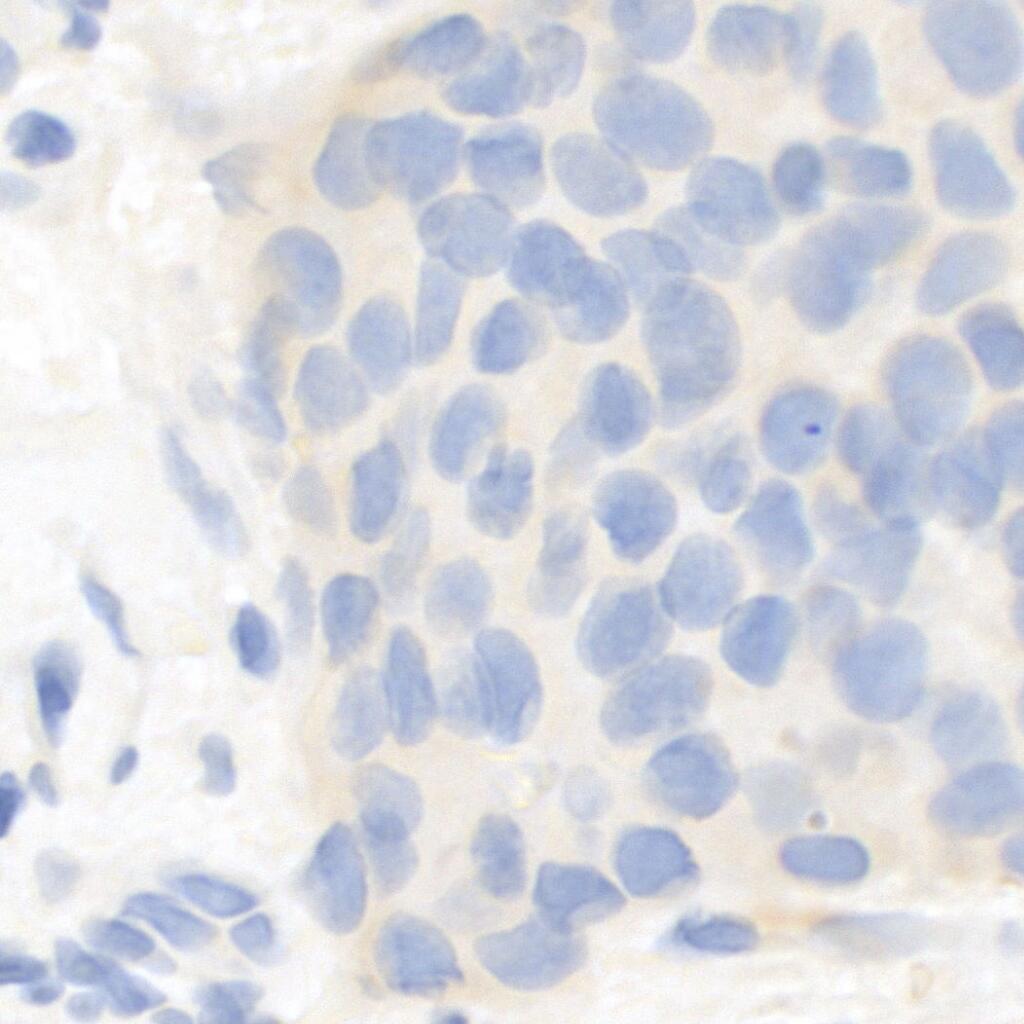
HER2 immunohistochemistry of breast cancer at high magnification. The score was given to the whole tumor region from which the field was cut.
IHC score of the tumor region: 0
Interpretation: negative